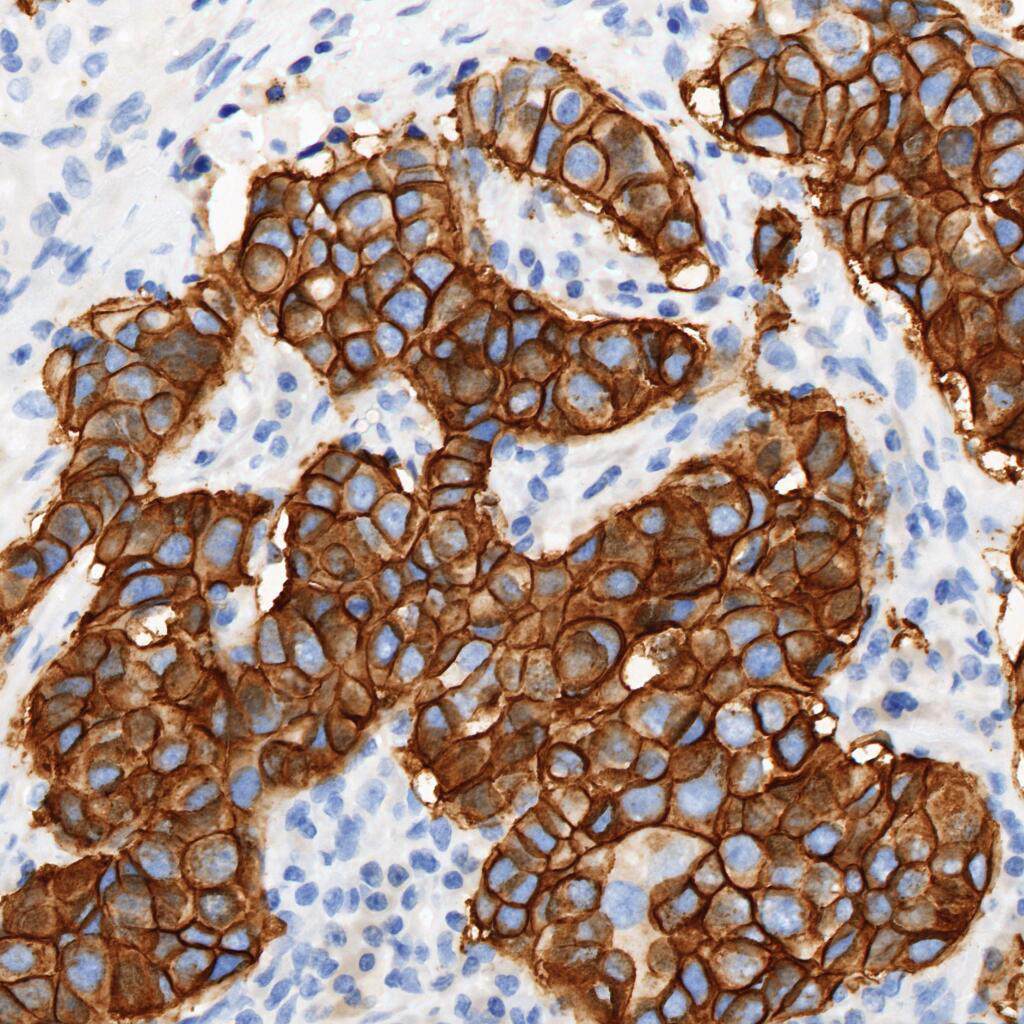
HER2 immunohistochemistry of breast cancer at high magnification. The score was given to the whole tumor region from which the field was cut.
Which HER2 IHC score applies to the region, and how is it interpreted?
HER2 score of the region: 3+, positive. This score means intense, complete circumferential membrane staining in over 10% of tumor cells.